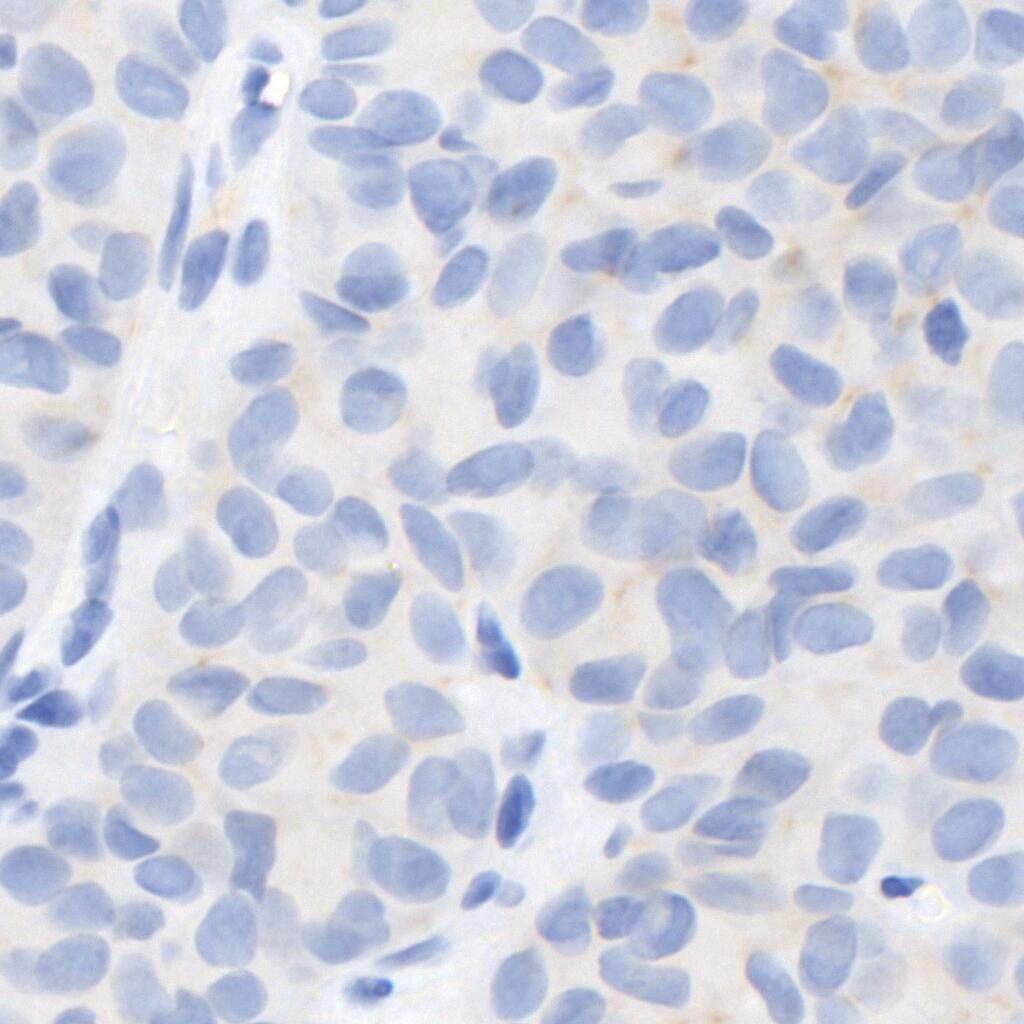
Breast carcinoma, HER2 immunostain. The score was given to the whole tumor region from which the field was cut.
HER2 score of the region: 0, negative.